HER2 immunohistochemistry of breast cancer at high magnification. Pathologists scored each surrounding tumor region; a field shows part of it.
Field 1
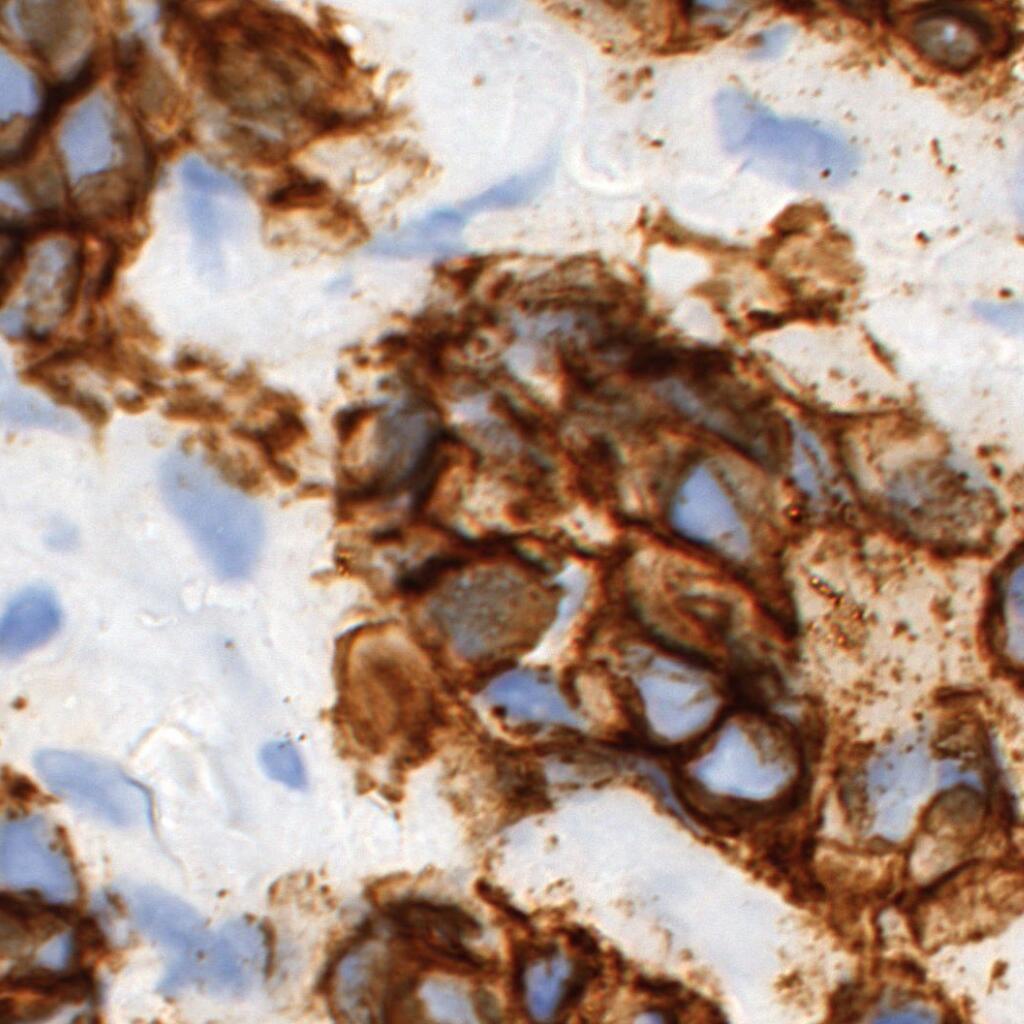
Region's HER2 IHC score: 3+, positive. This score means strong, complete circumferential membrane staining in more than 10% of tumor cells. One field does not decide a patient's score, which is read over all tumor cells in the specimen.
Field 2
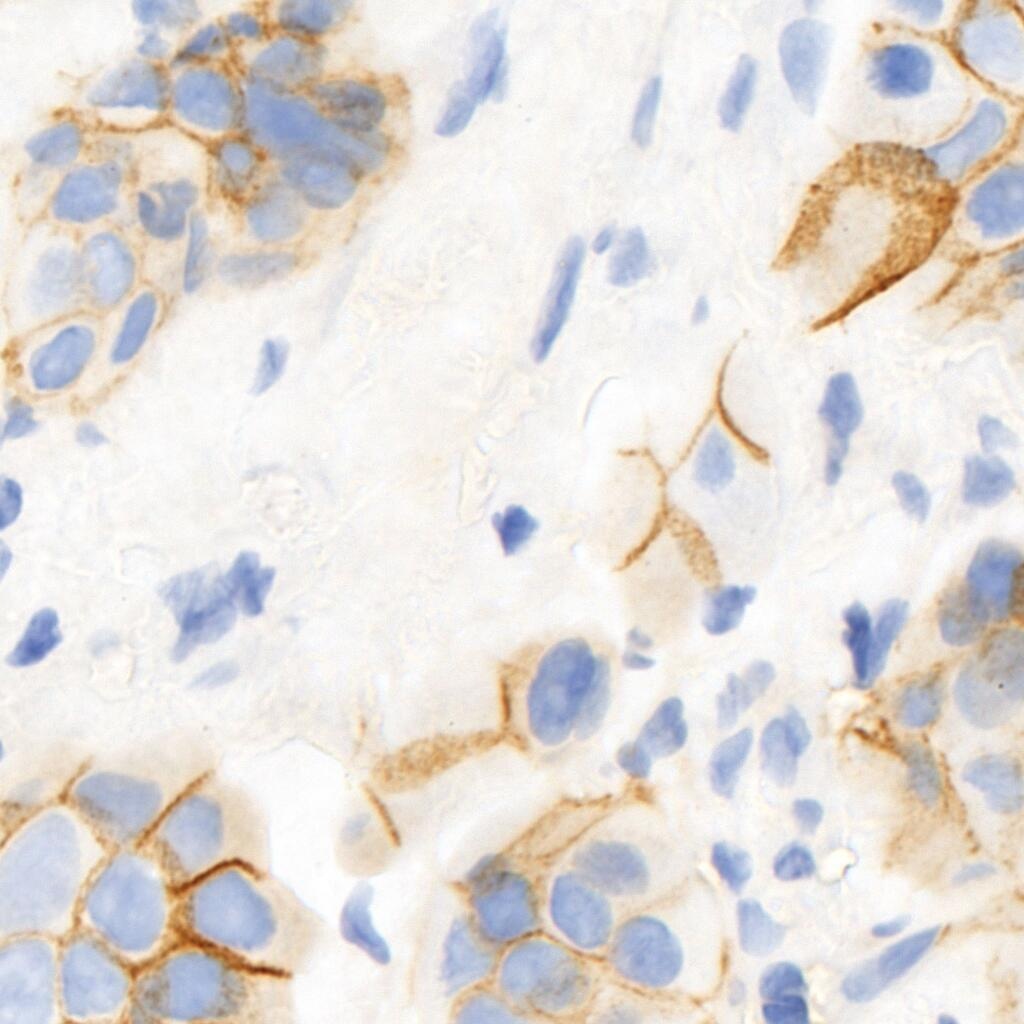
IHC score of the tumor region: 2+, equivocal. This score means weak to moderate circumferential membrane staining in over 10% of tumor cells.